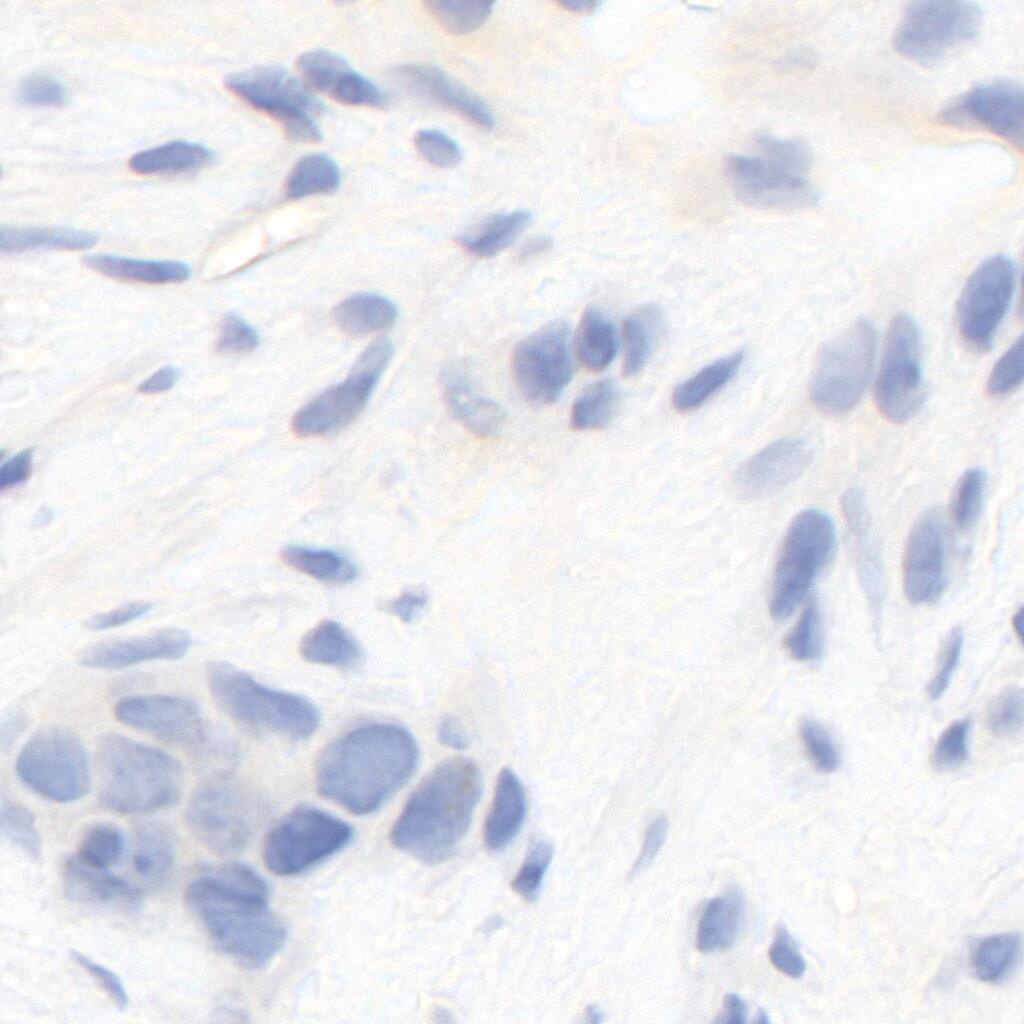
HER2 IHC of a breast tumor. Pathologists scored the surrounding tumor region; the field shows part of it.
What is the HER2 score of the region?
The region scores 0, which is negative.